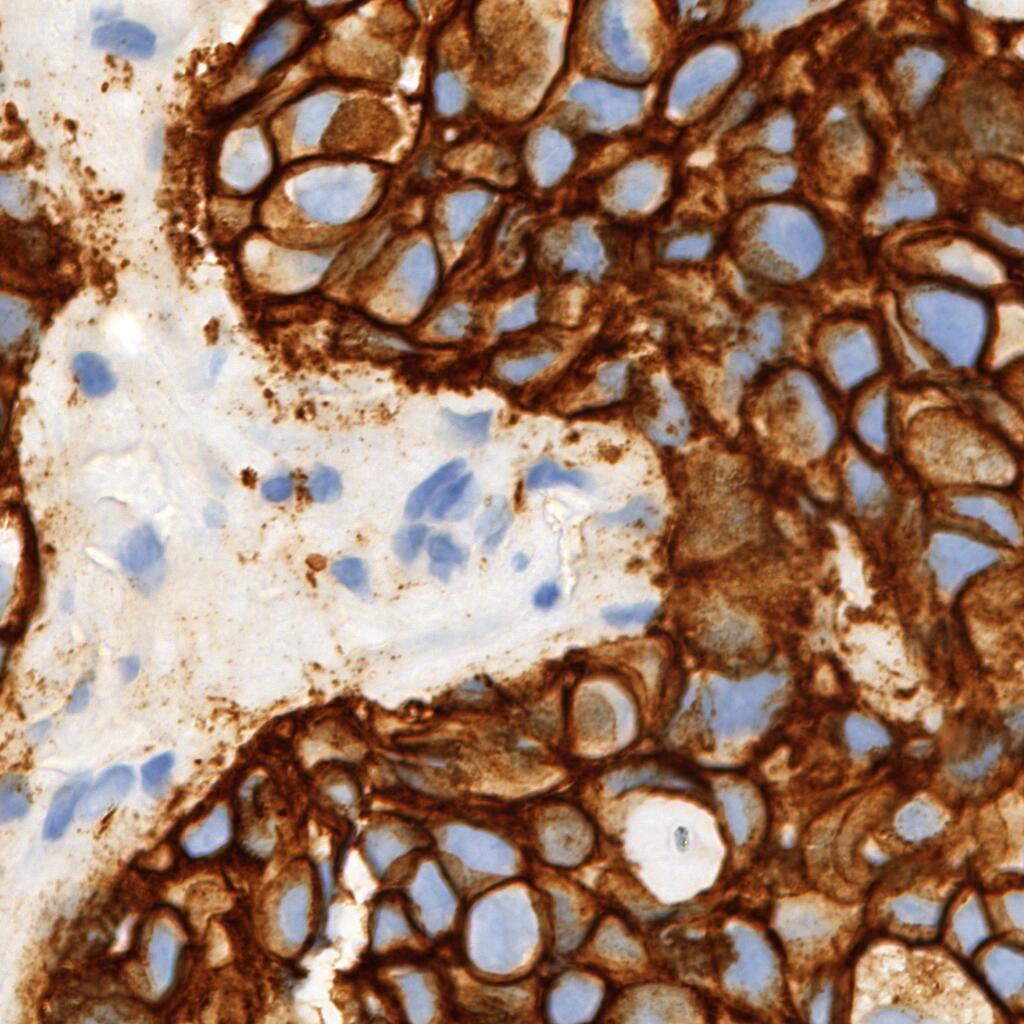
HER2 IHC of a breast tumor.
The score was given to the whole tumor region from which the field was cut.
The region is positive for HER2 by immunohistochemistry (score 3+).